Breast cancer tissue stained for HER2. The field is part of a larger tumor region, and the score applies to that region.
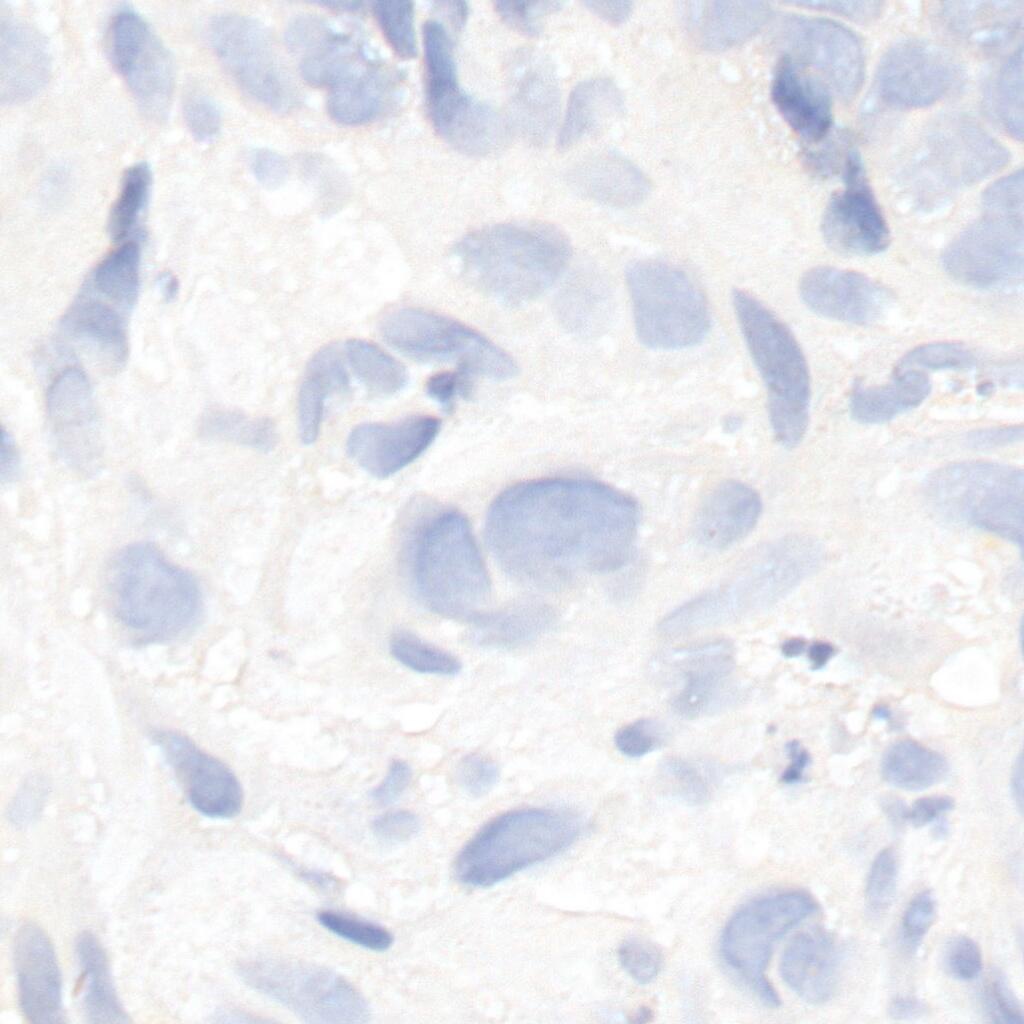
HER2 score of the region: 0
Interpretation: negative